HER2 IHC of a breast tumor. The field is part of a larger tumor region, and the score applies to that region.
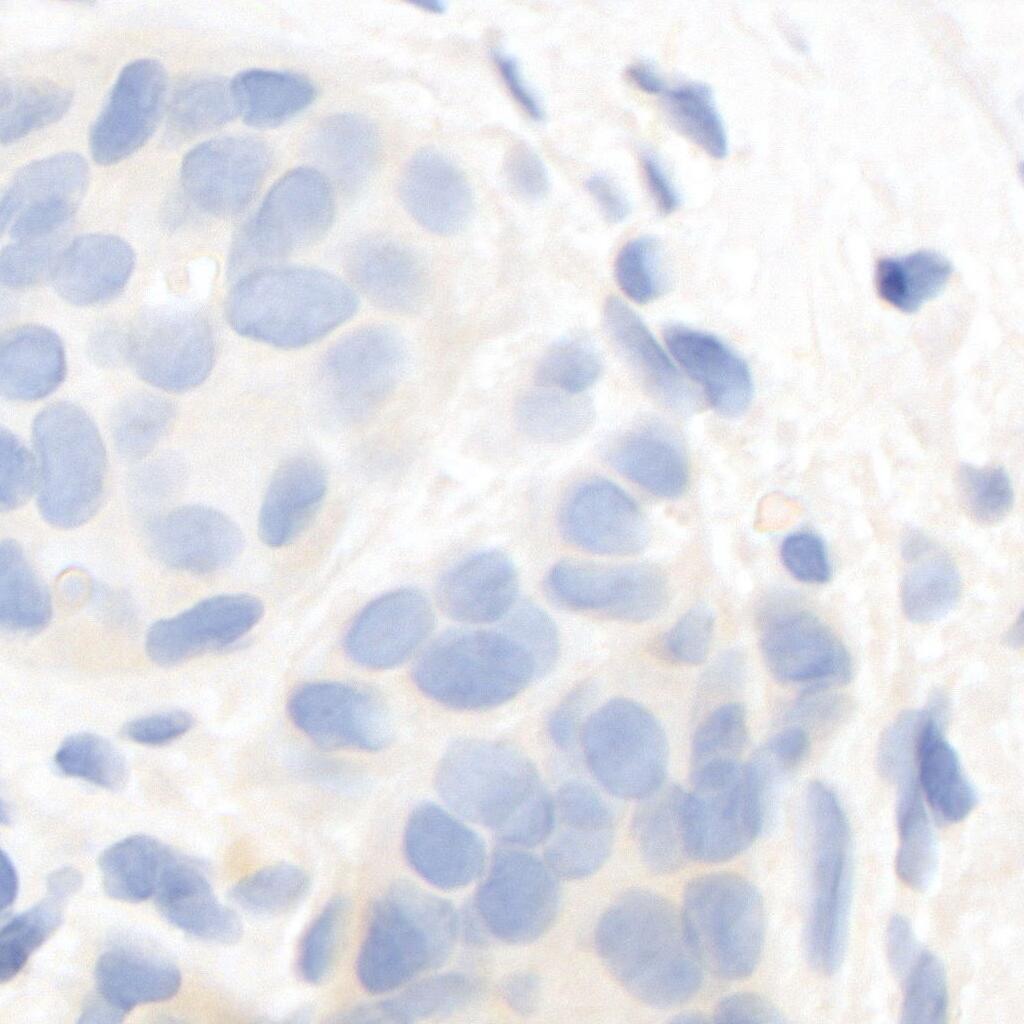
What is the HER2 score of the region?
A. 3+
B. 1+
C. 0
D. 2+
C. 0